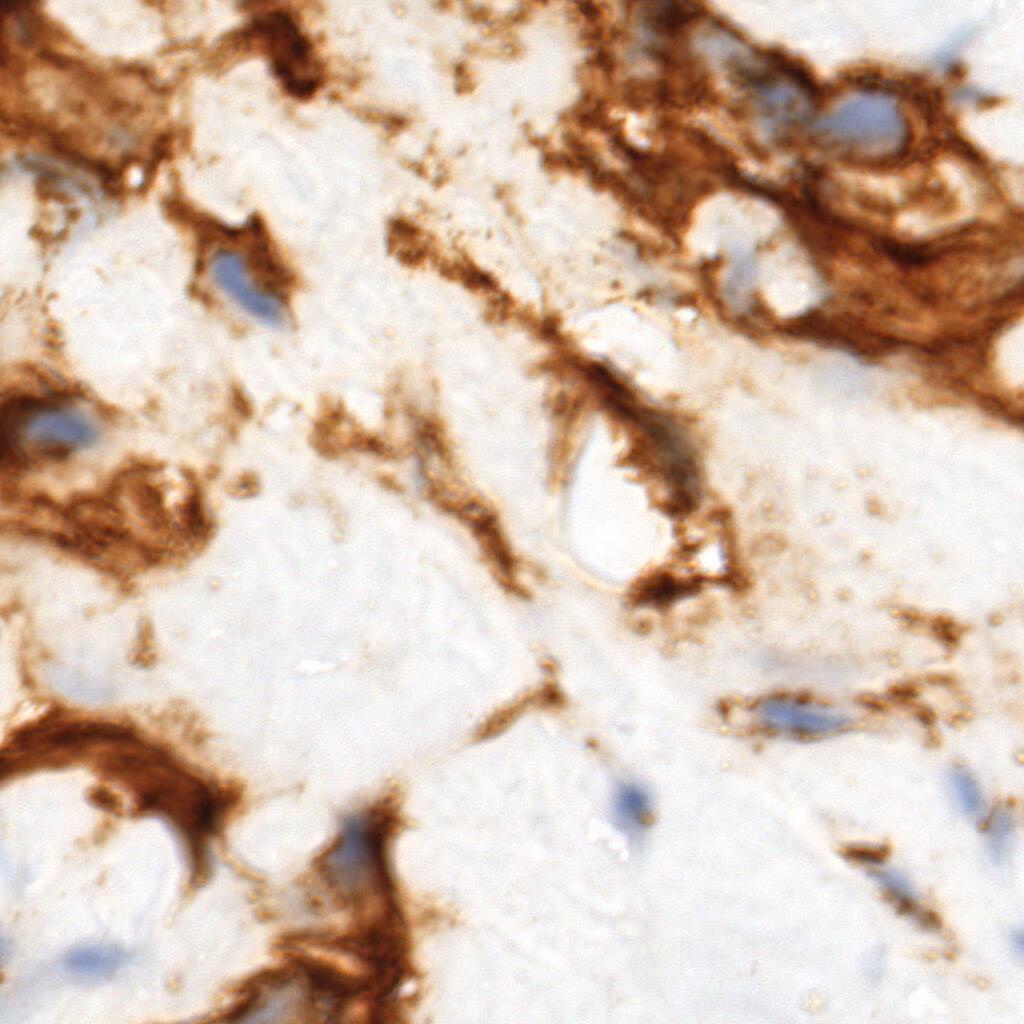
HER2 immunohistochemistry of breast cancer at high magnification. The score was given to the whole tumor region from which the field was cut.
{"region_her2_score": "3+", "interpretation": "positive"}